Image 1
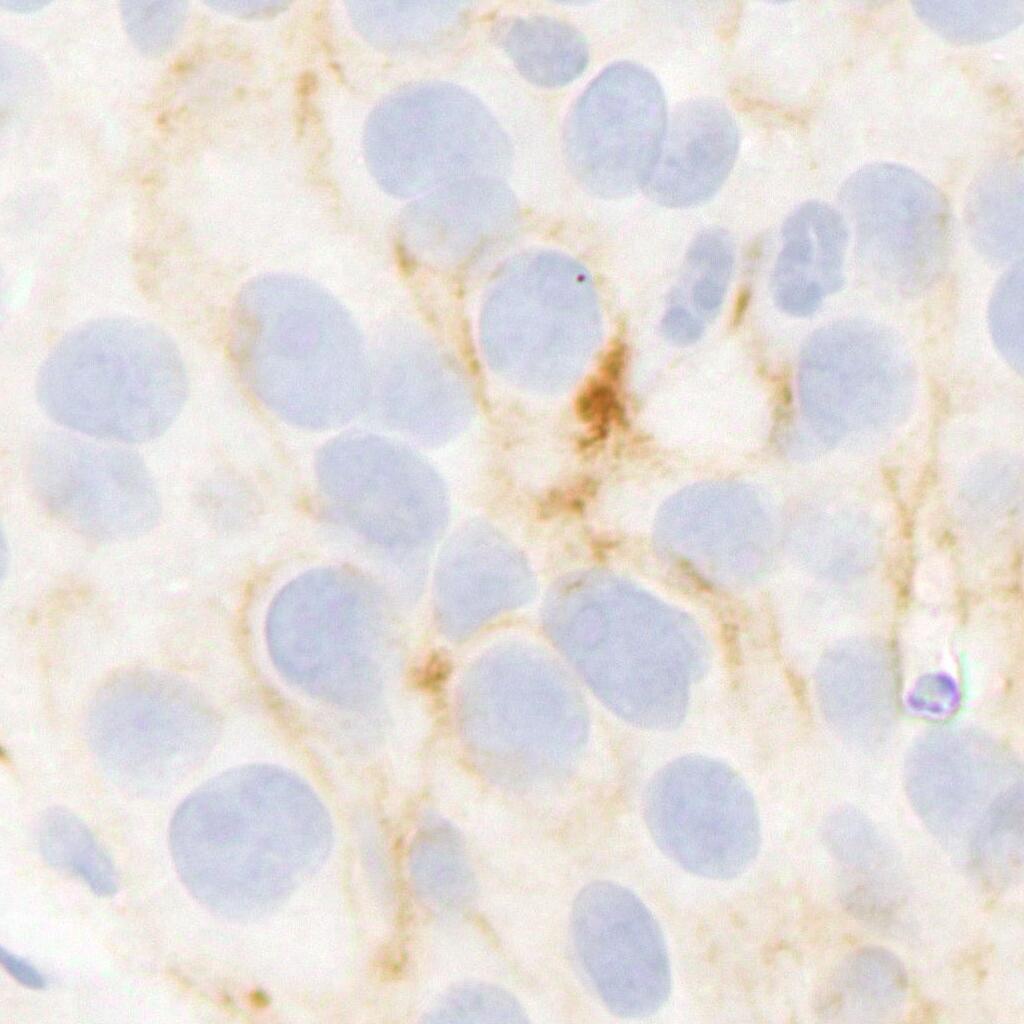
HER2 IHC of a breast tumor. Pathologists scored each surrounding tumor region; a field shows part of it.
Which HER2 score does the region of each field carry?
IHC score of the tumor region: 1+, negative.
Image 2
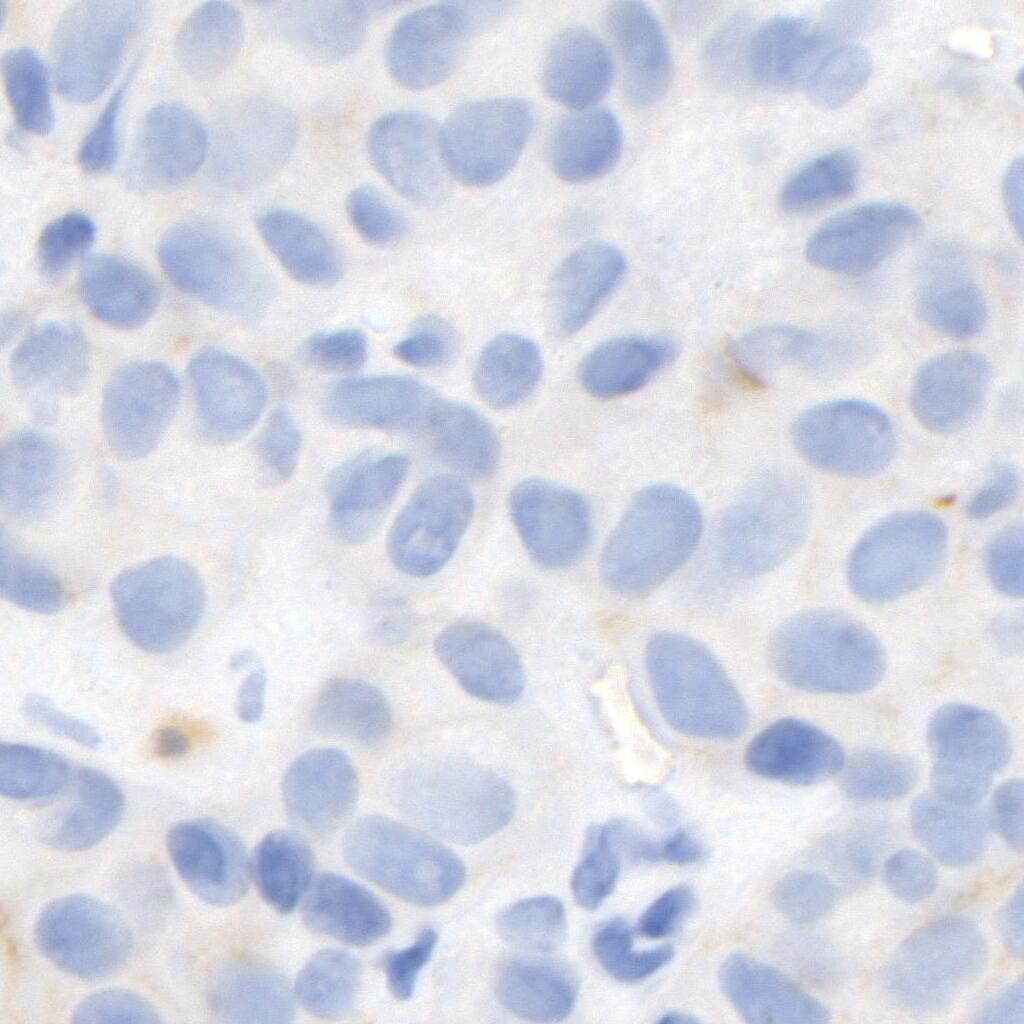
The region is negative for HER2 by immunohistochemistry (score 0).
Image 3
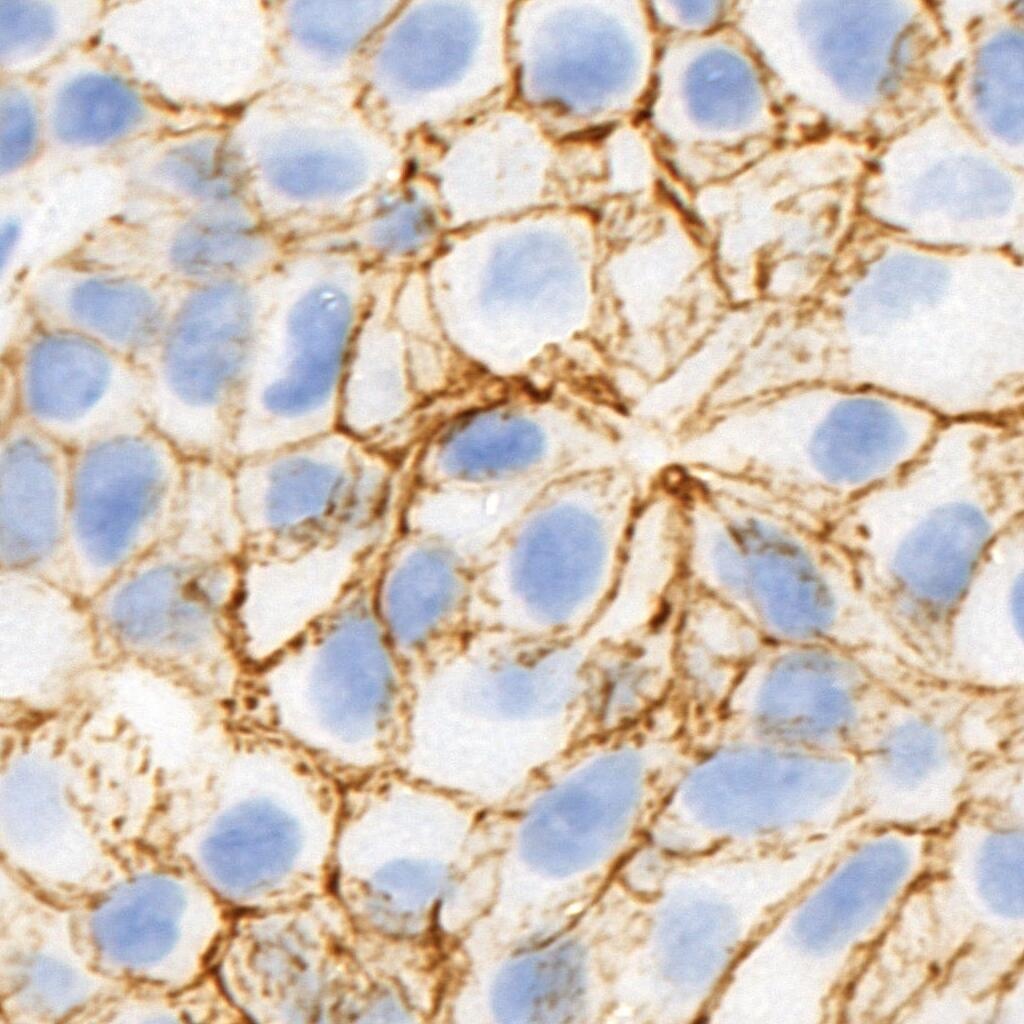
The region scores 2+, a score defined as weak to moderate complete membrane staining in more than 10% of tumor cells. The result is equivocal.